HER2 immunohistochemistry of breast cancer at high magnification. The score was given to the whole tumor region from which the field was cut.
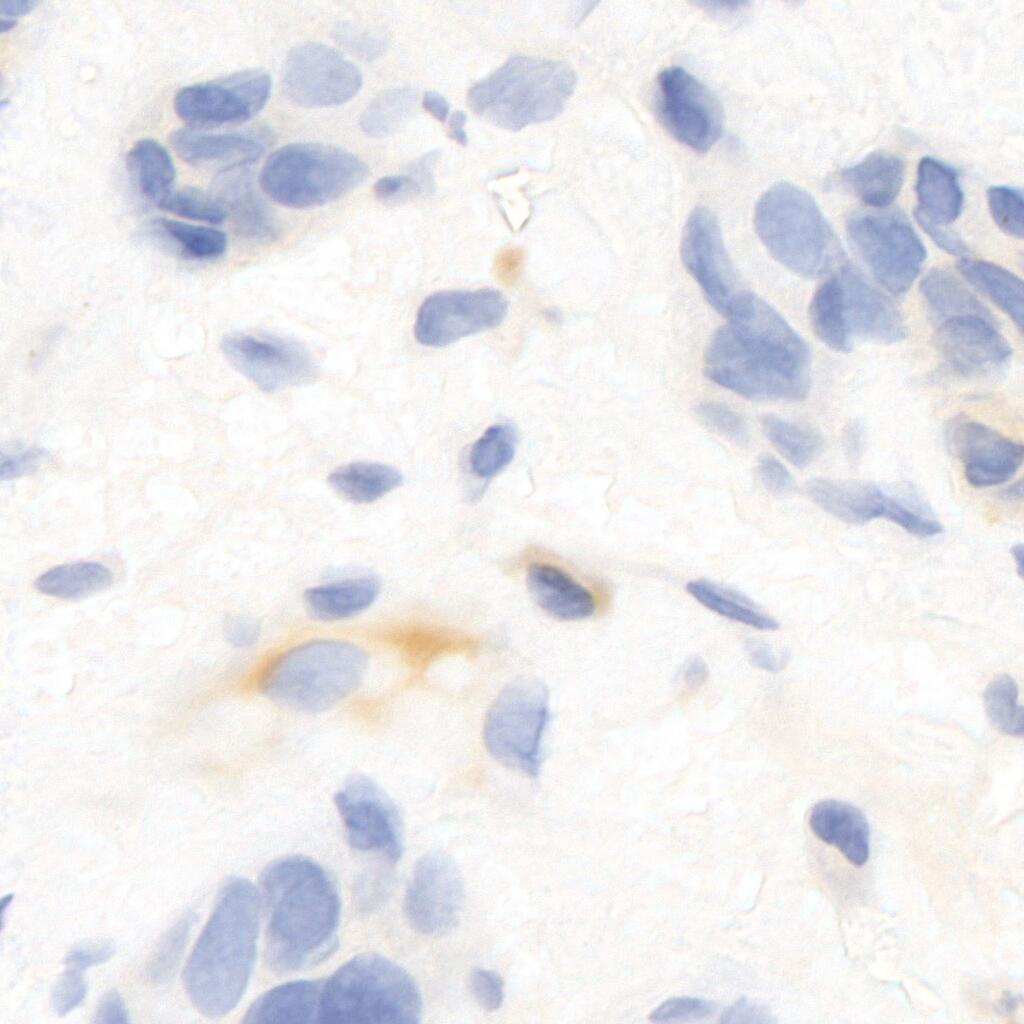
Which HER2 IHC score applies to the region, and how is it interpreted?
HER2 score of the region: 0 (negative).